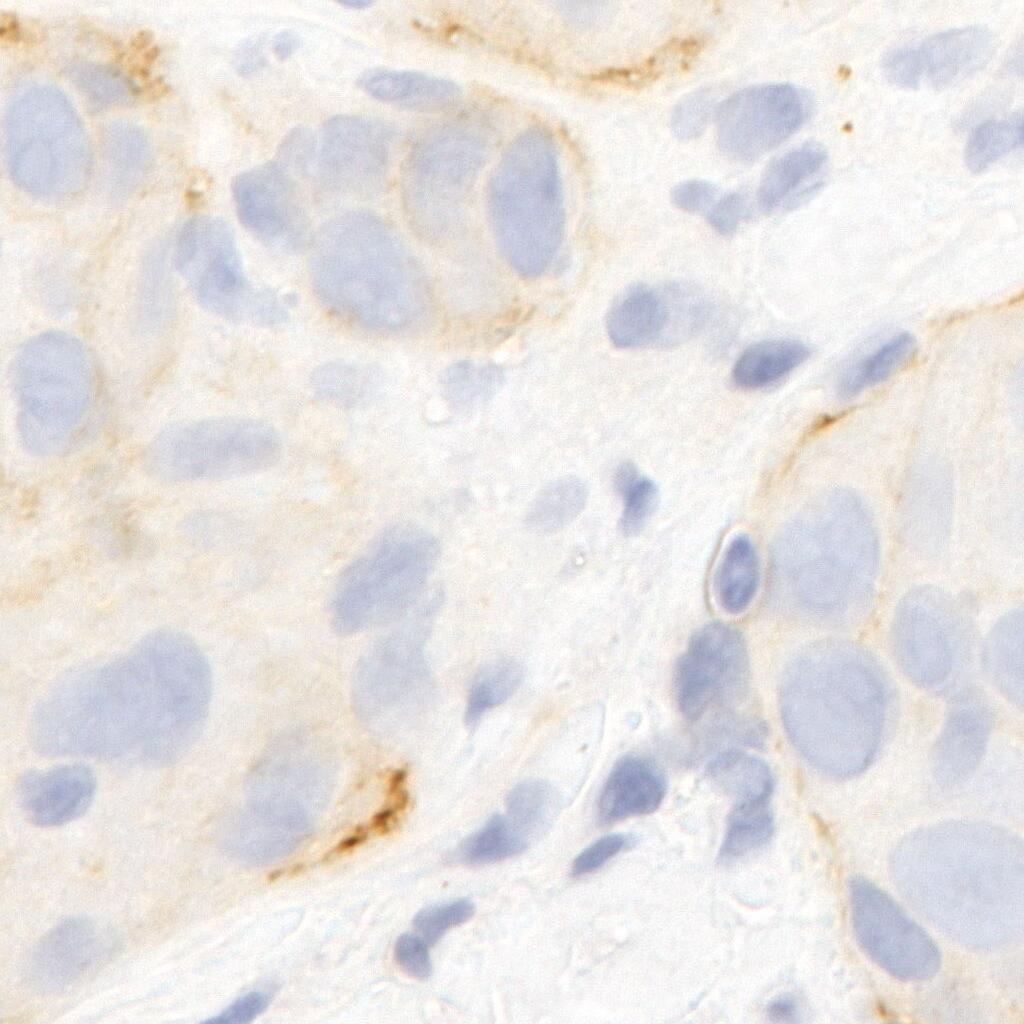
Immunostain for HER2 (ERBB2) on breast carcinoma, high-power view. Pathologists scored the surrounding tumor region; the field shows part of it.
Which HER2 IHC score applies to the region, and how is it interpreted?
The region is negative for HER2 by immunohistochemistry (score 1+). A patient's HER2 score is read over the whole tumor, not one field.